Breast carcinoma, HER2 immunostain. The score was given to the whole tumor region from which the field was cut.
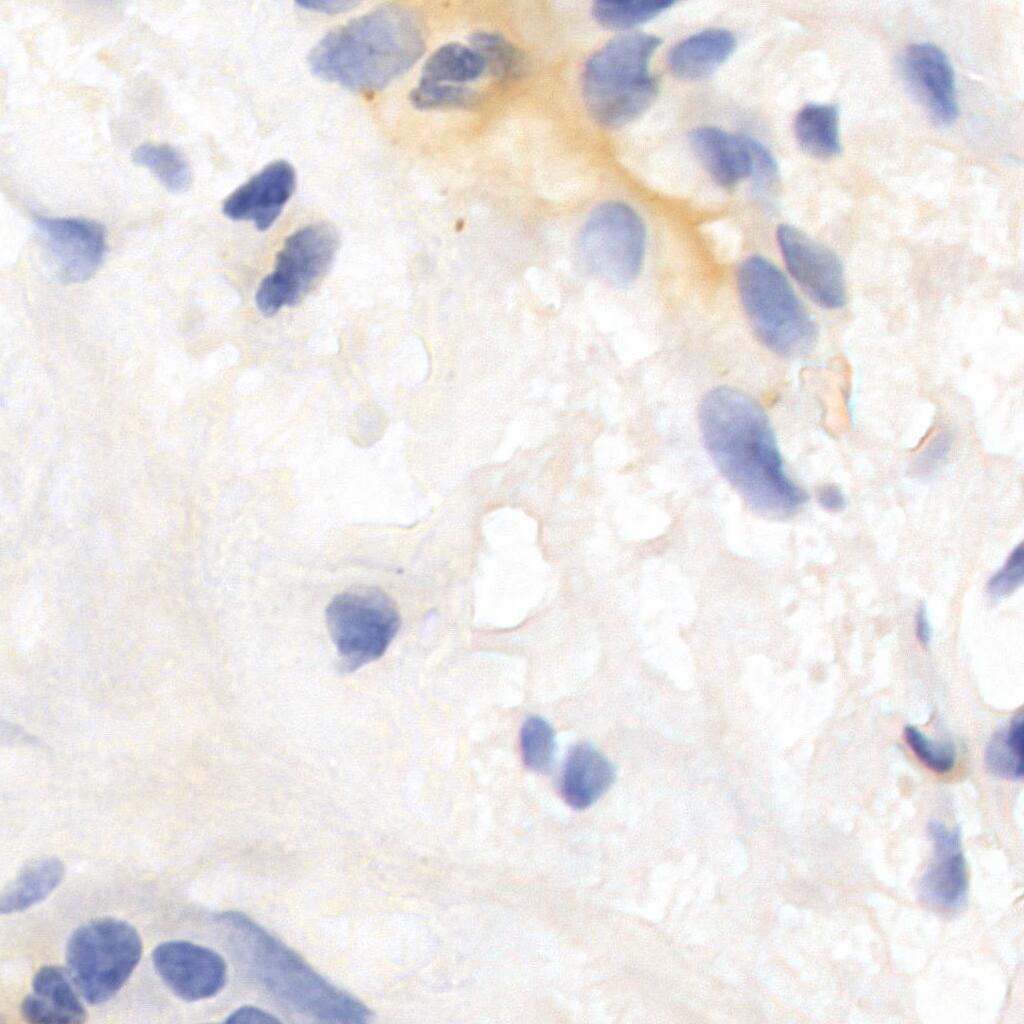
IHC score of the tumor region: 0 (negative).